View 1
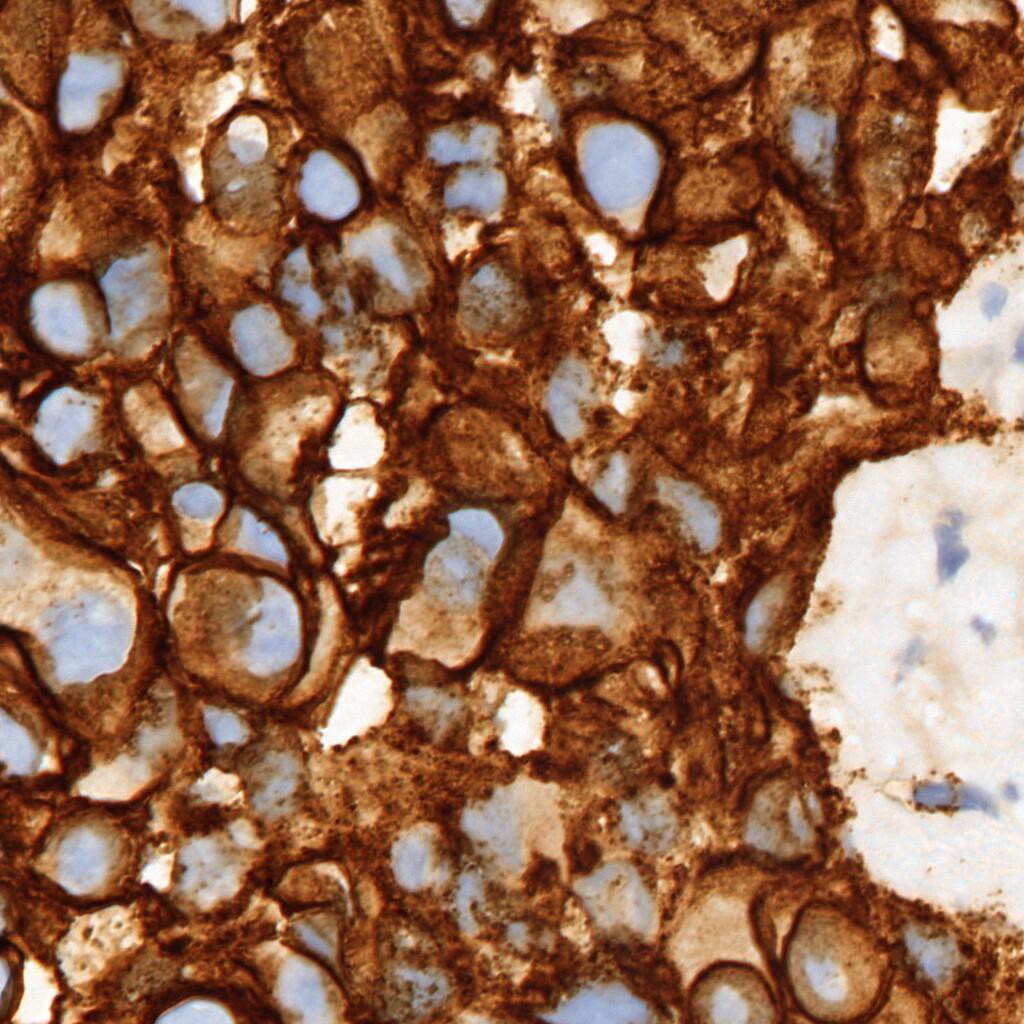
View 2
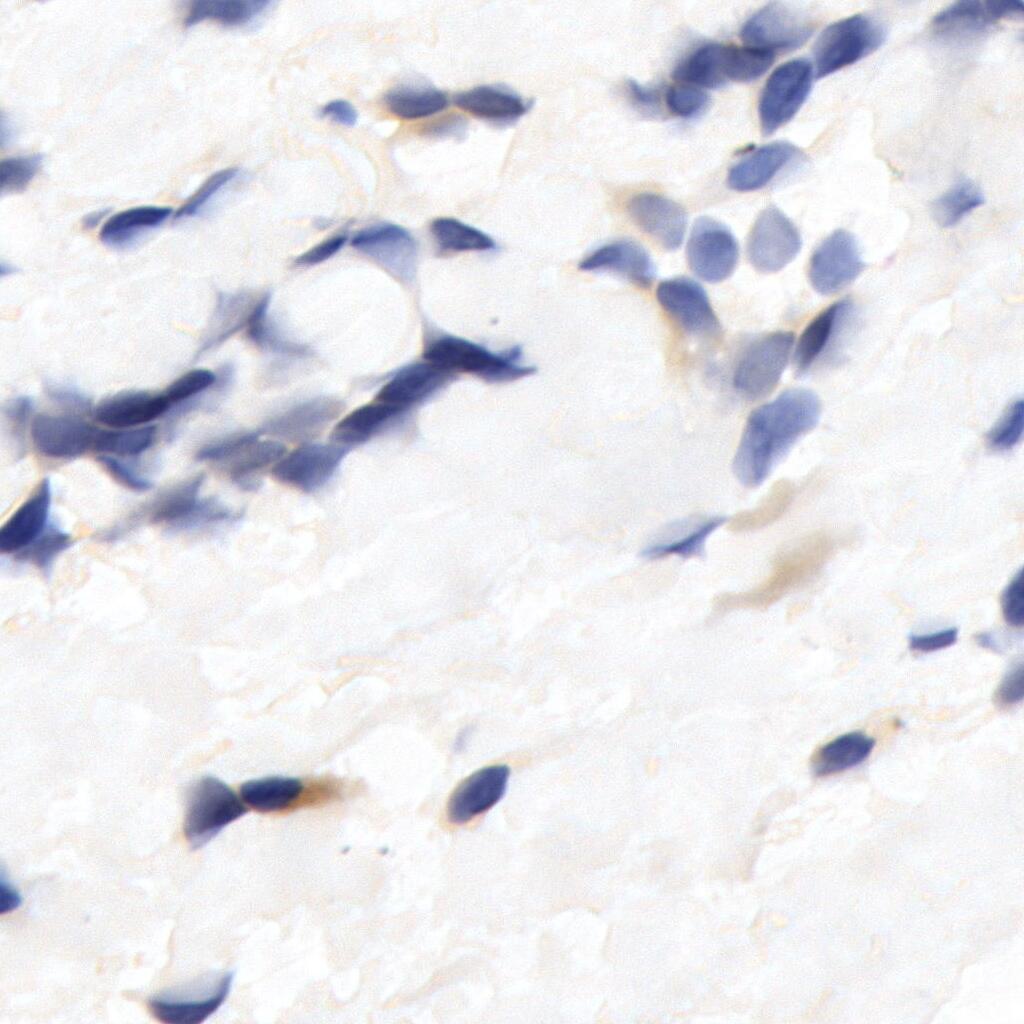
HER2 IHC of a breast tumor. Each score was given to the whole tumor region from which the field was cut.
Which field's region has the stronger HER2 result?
The region of View 1 (3+) scores higher than the region of View 2 (0).
View 1: positive.
View 2: negative.